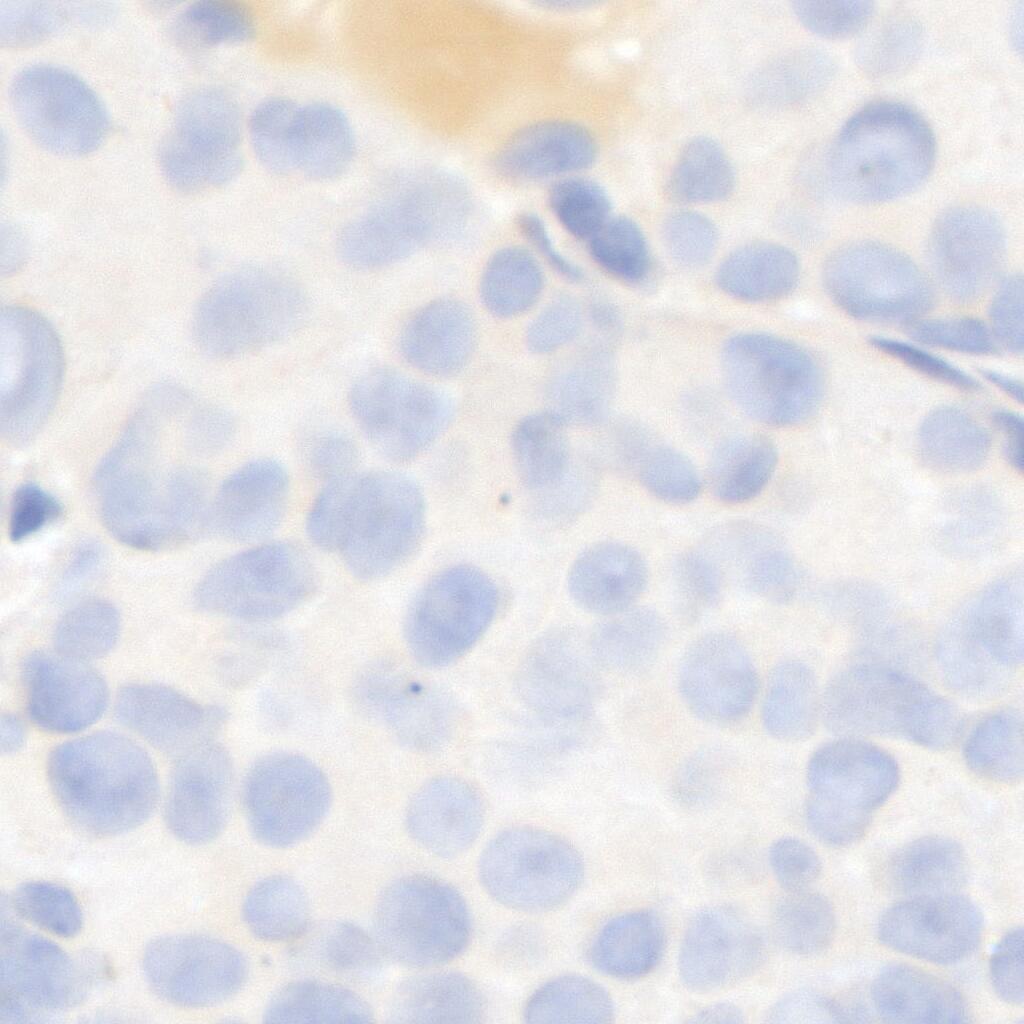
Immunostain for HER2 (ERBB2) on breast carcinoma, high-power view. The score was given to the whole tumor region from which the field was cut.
Region's HER2 IHC score: 0
Interpretation: negative